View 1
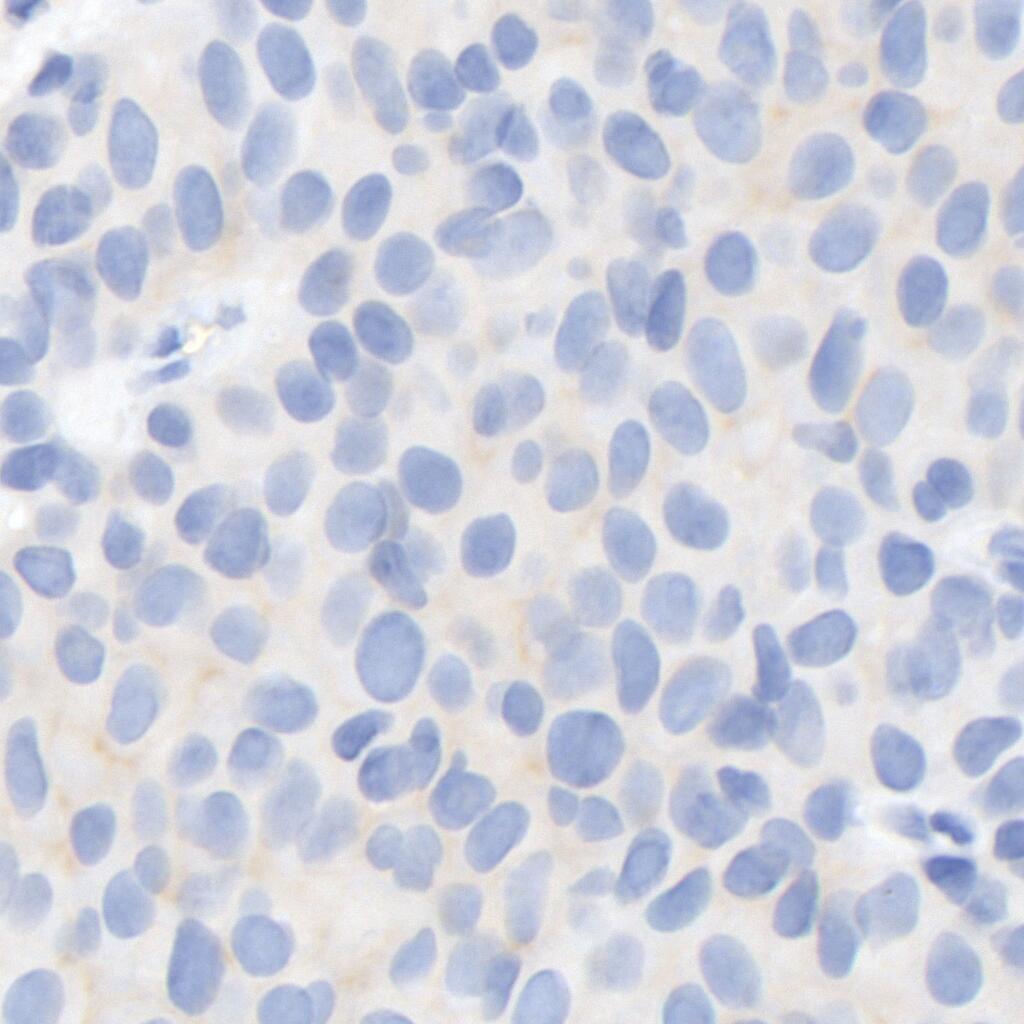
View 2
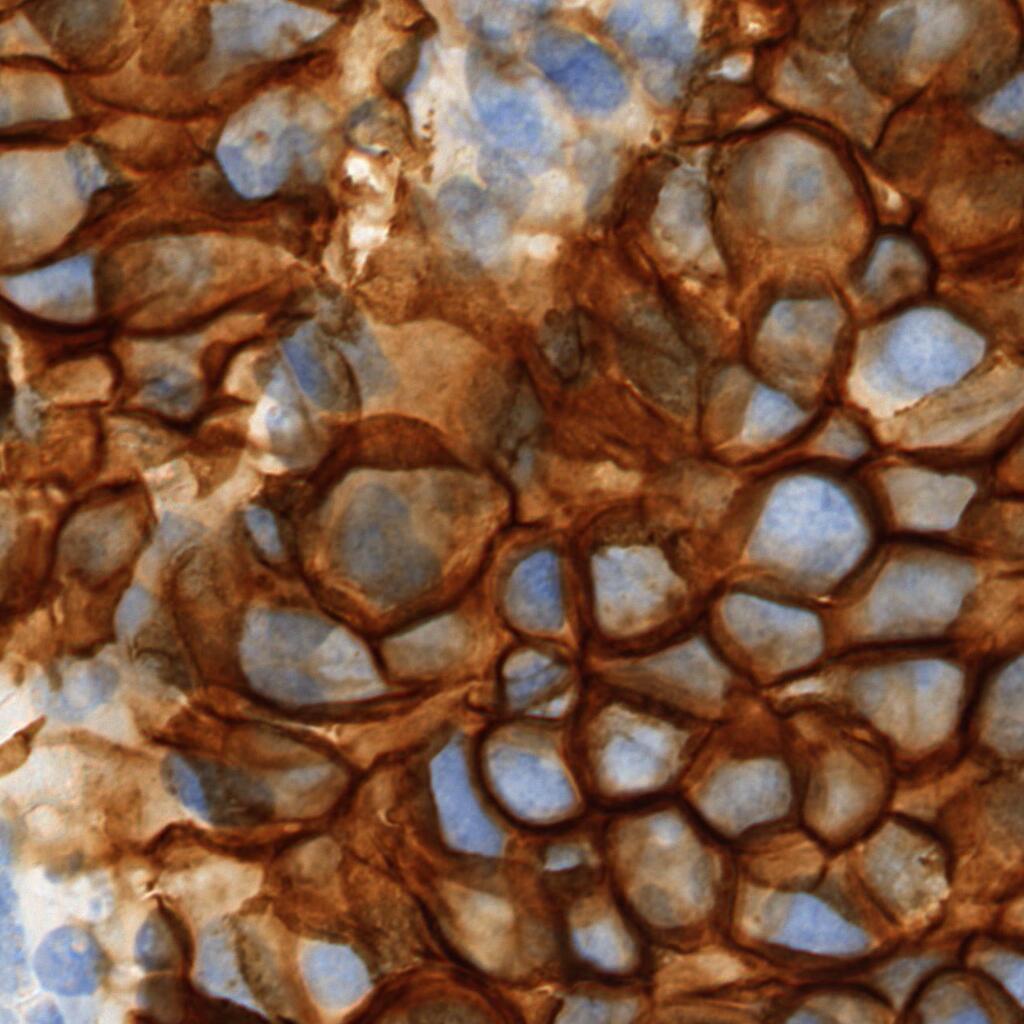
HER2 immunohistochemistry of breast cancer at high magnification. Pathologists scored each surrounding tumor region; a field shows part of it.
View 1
The region is negative for HER2 by immunohistochemistry (score 0).
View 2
The region is positive for HER2 by immunohistochemistry (score 3+).